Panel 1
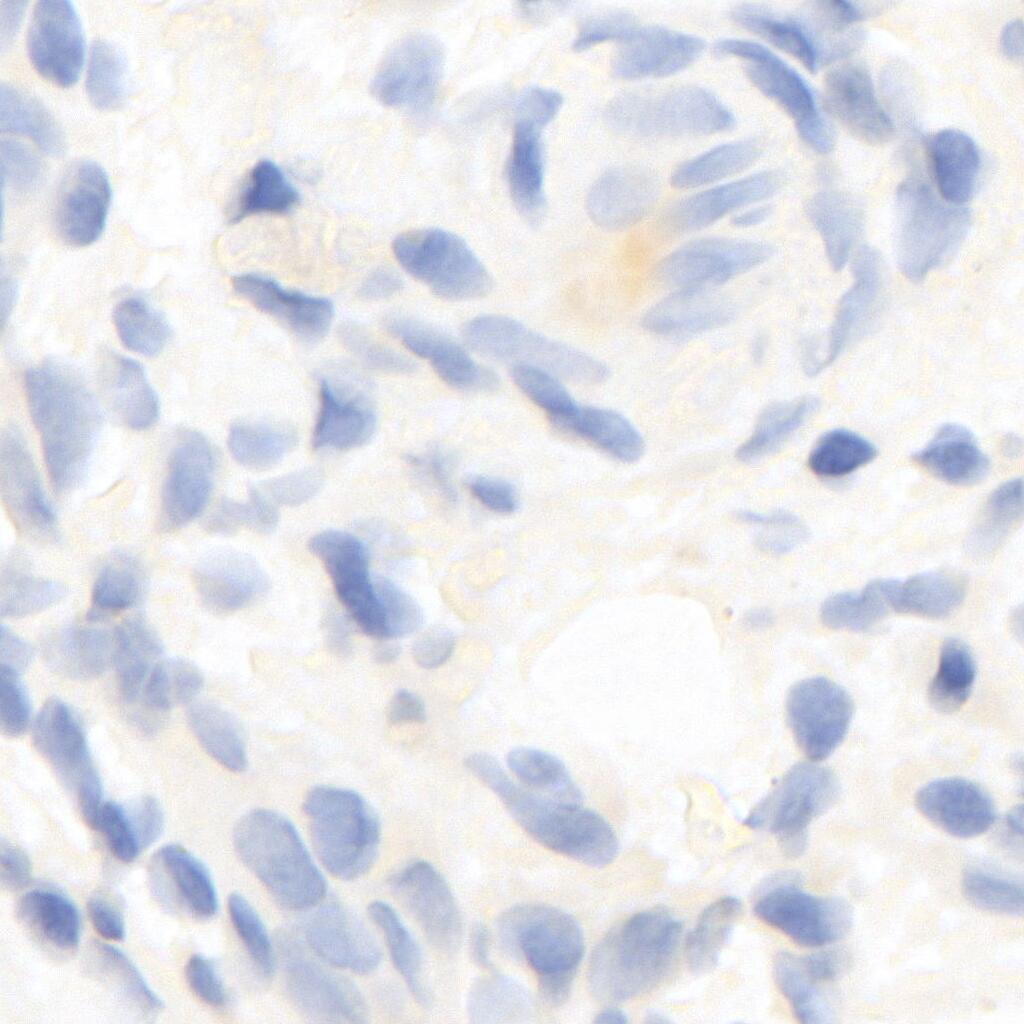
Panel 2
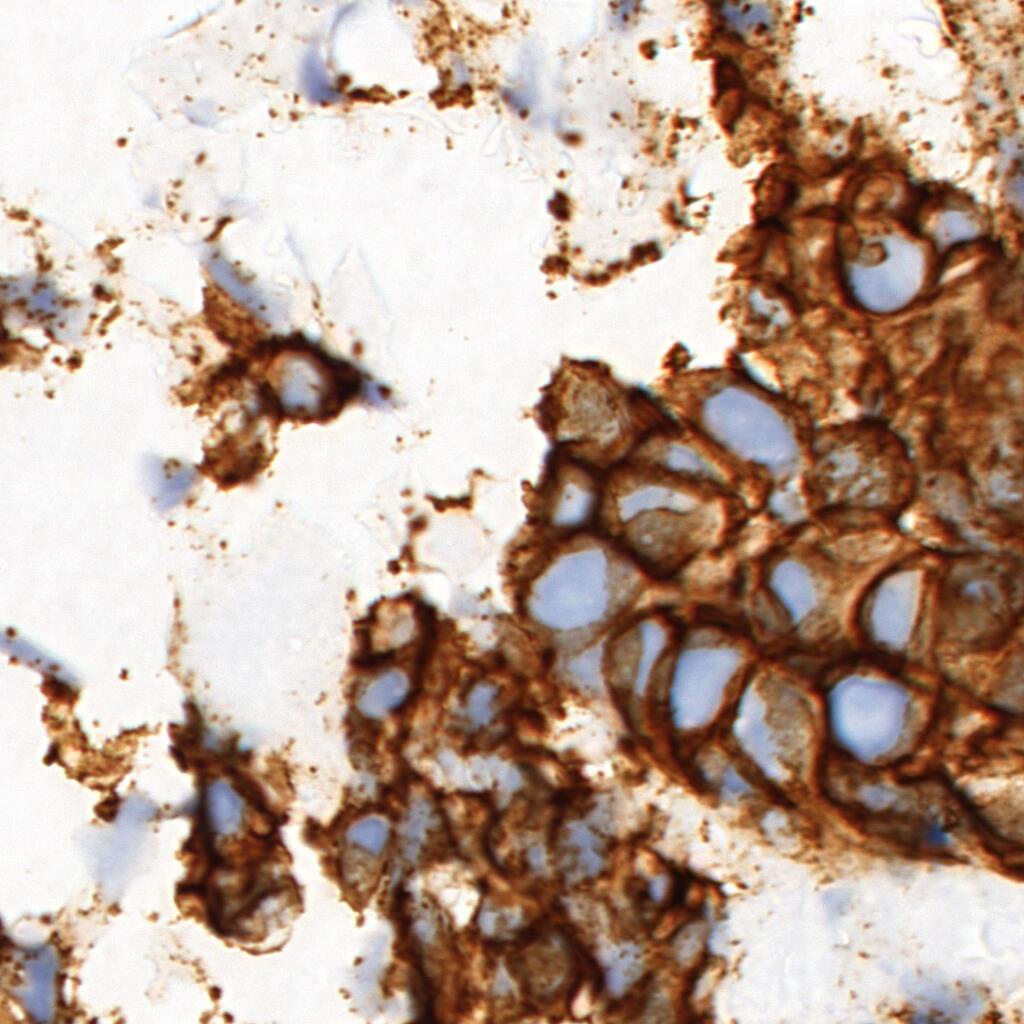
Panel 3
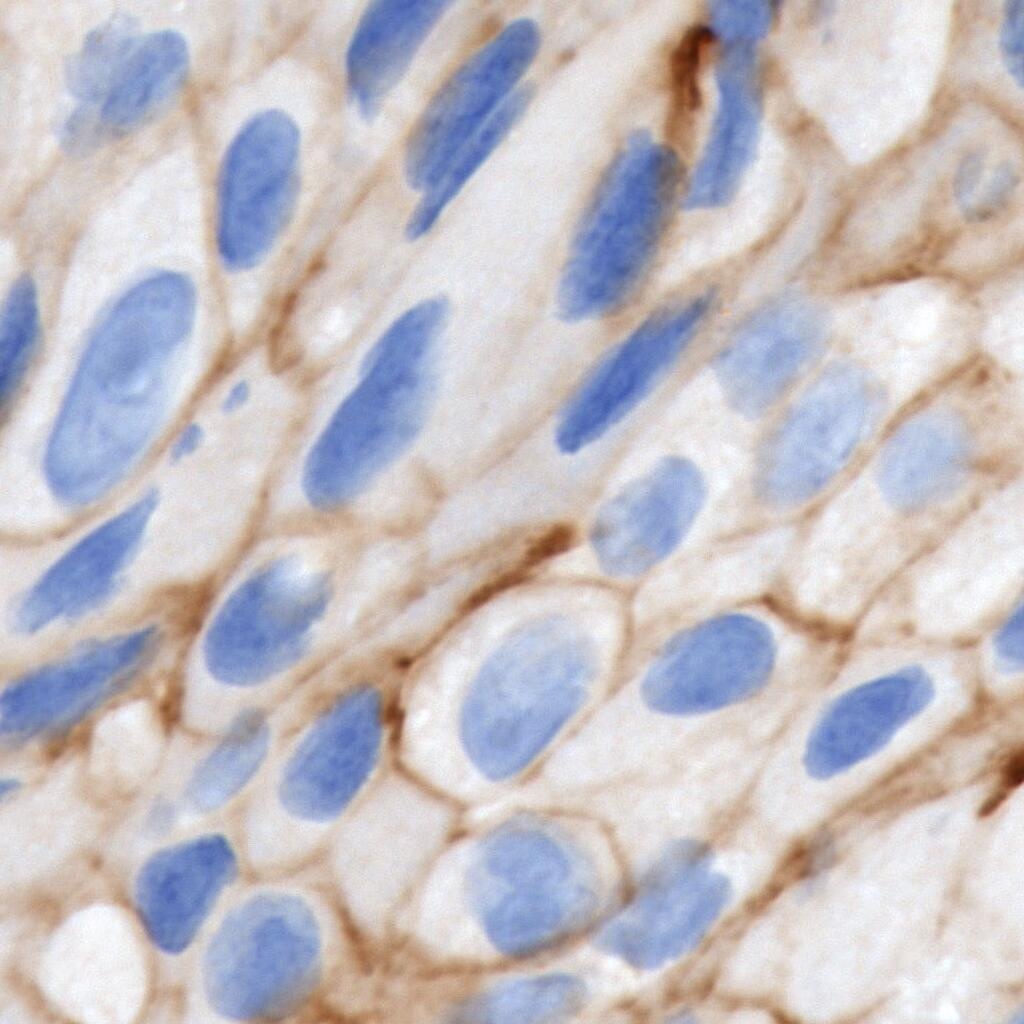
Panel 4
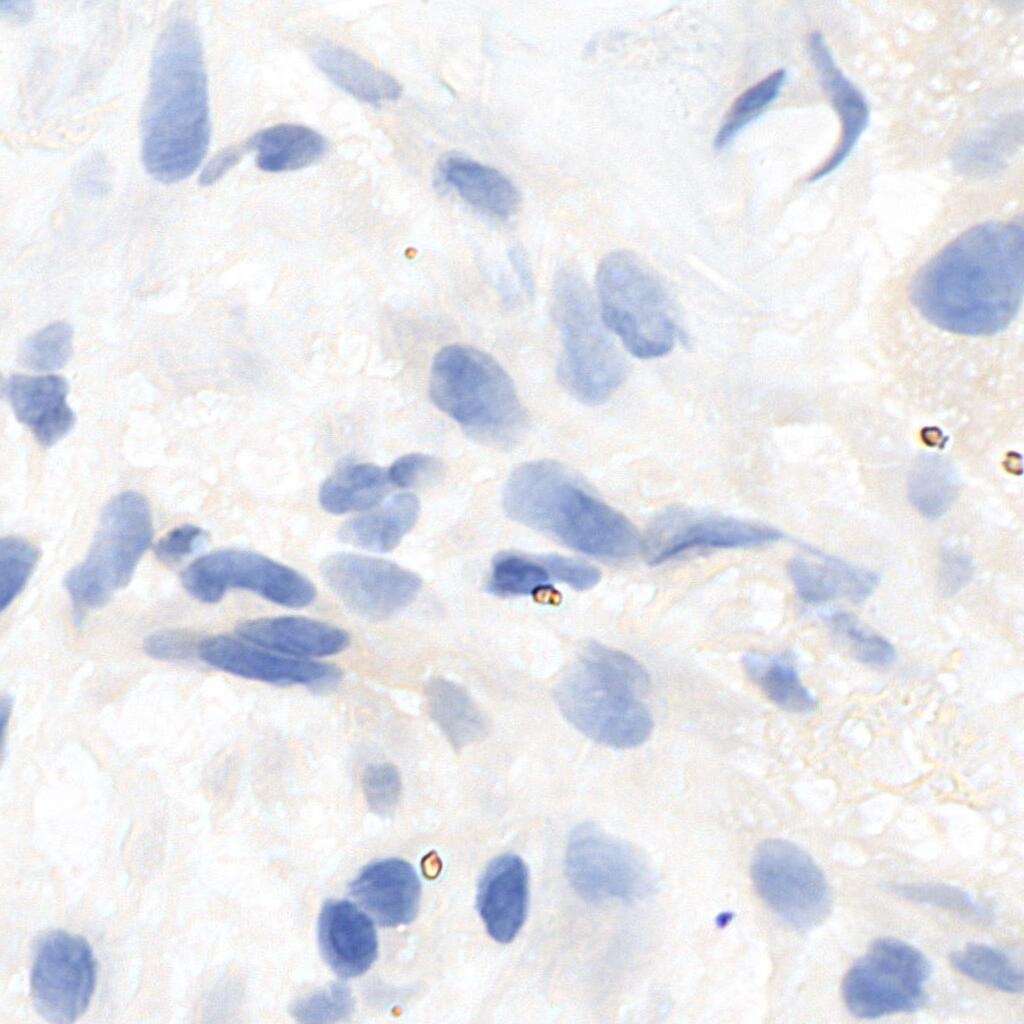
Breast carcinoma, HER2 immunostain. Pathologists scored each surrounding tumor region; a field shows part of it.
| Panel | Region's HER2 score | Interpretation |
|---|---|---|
| 1 | 0 | negative |
| 2 | 3+ | positive |
| 3 | 2+ | equivocal |
| 4 | 0 | negative |